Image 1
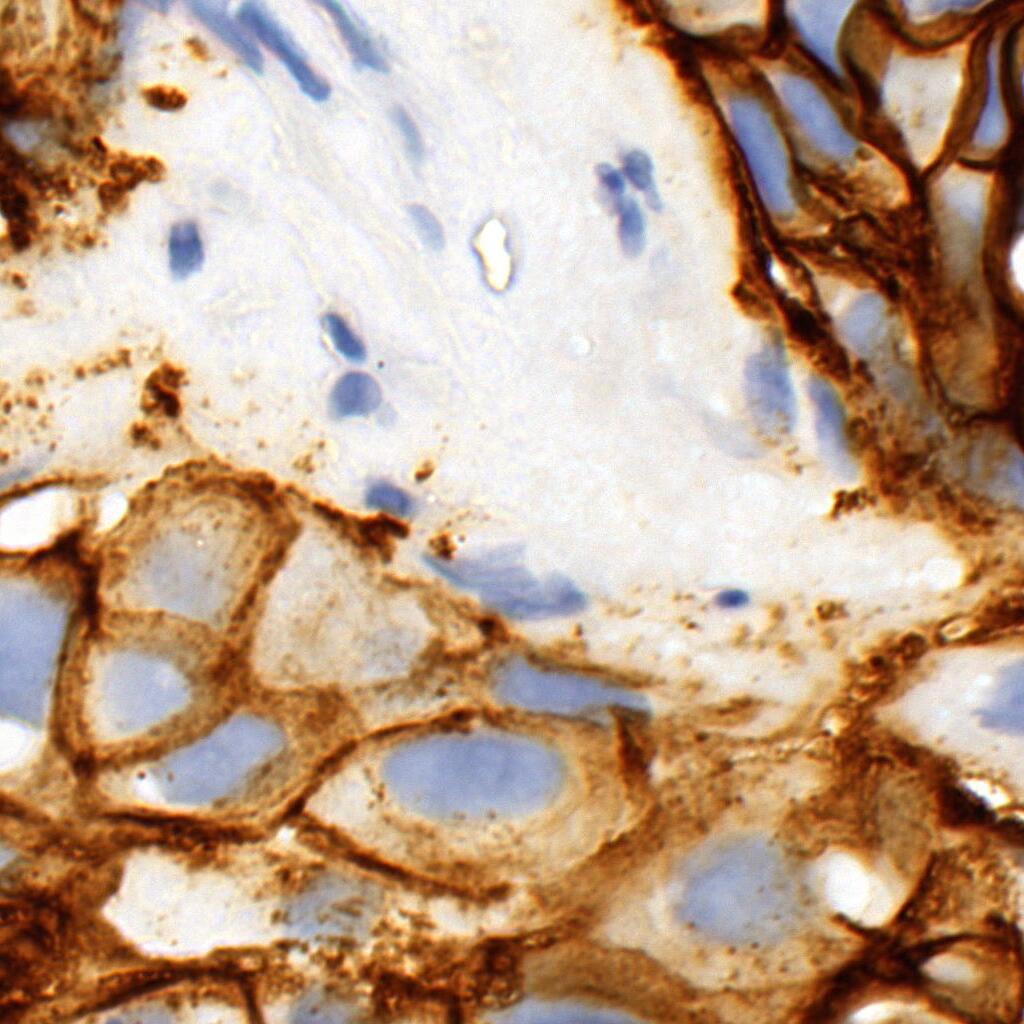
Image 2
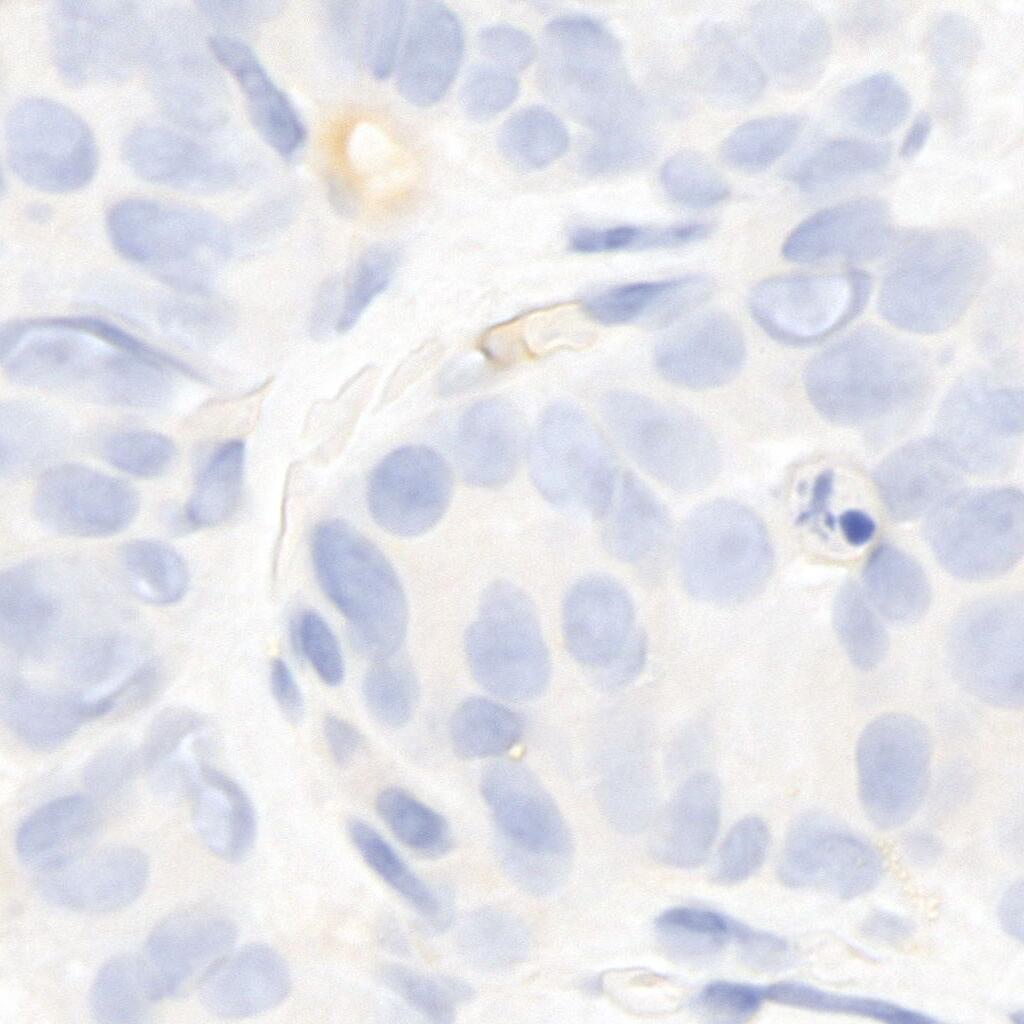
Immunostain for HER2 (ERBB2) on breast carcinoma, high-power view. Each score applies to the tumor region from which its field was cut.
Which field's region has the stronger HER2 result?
The region of Image 1 (3+) scores higher than the region of Image 2 (0).
Image 1: positive.
Image 2: negative.